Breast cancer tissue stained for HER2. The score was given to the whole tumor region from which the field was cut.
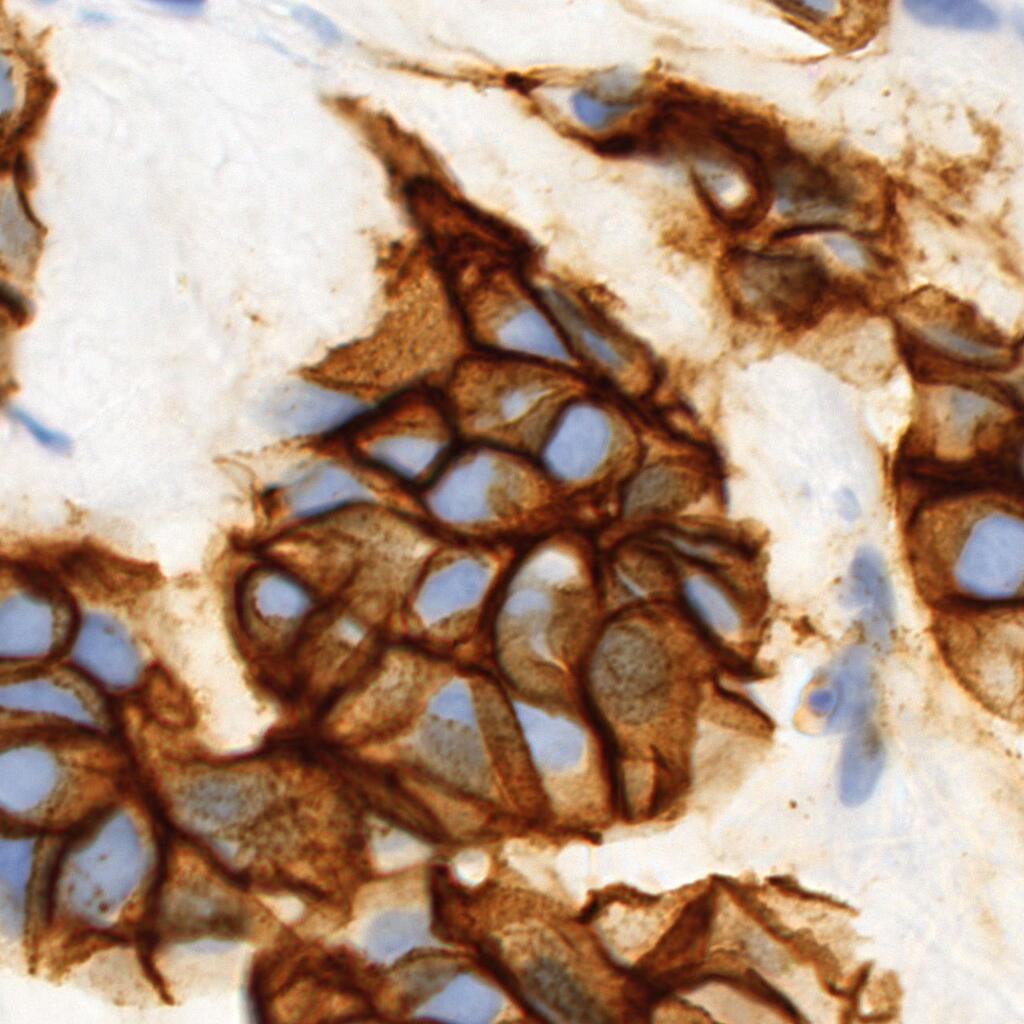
The region scores 3+, a score defined as intense, complete circumferential membrane staining in over 10% of tumor cells. The result is positive.